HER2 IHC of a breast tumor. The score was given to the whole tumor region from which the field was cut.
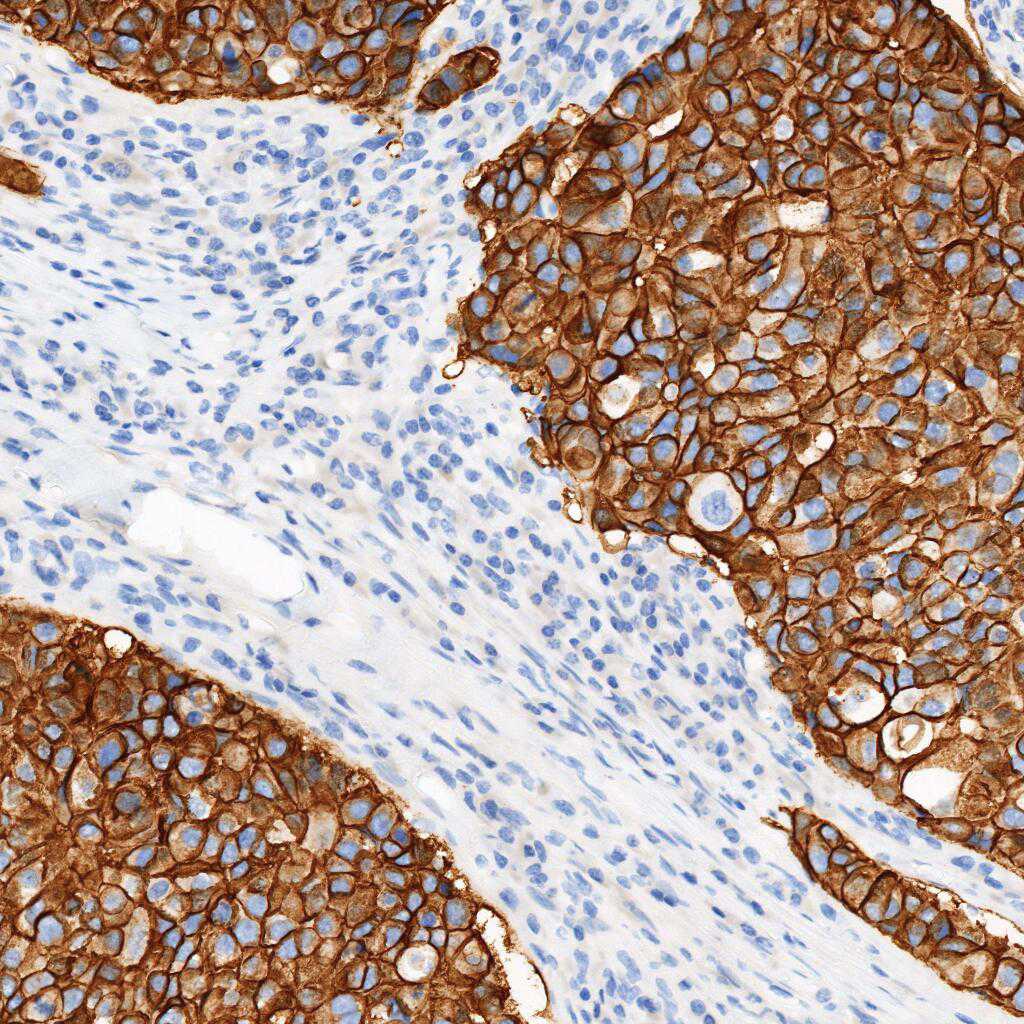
{"region_her2_ihc_score": "3+", "interpretation": "positive"}